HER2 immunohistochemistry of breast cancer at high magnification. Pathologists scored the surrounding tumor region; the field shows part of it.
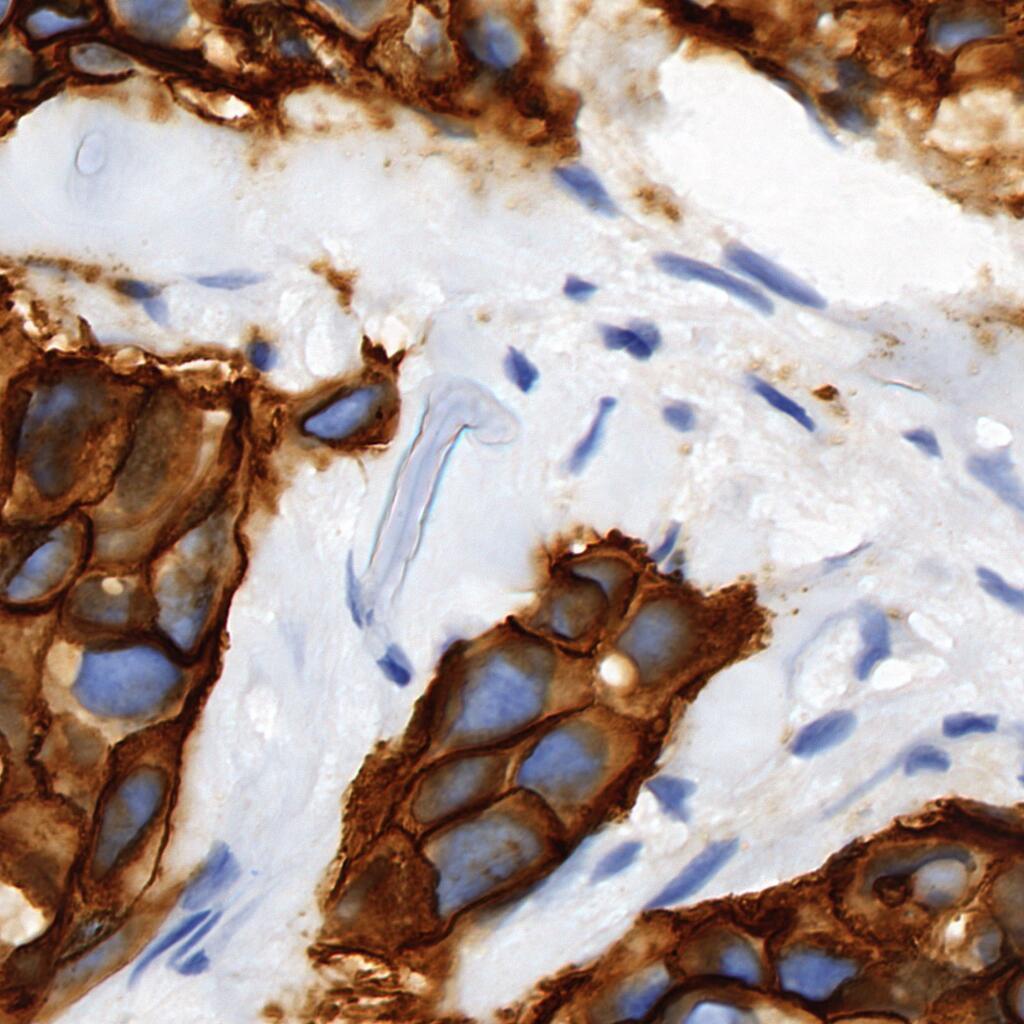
{"region_her2_score": "3+", "interpretation": "positive"}